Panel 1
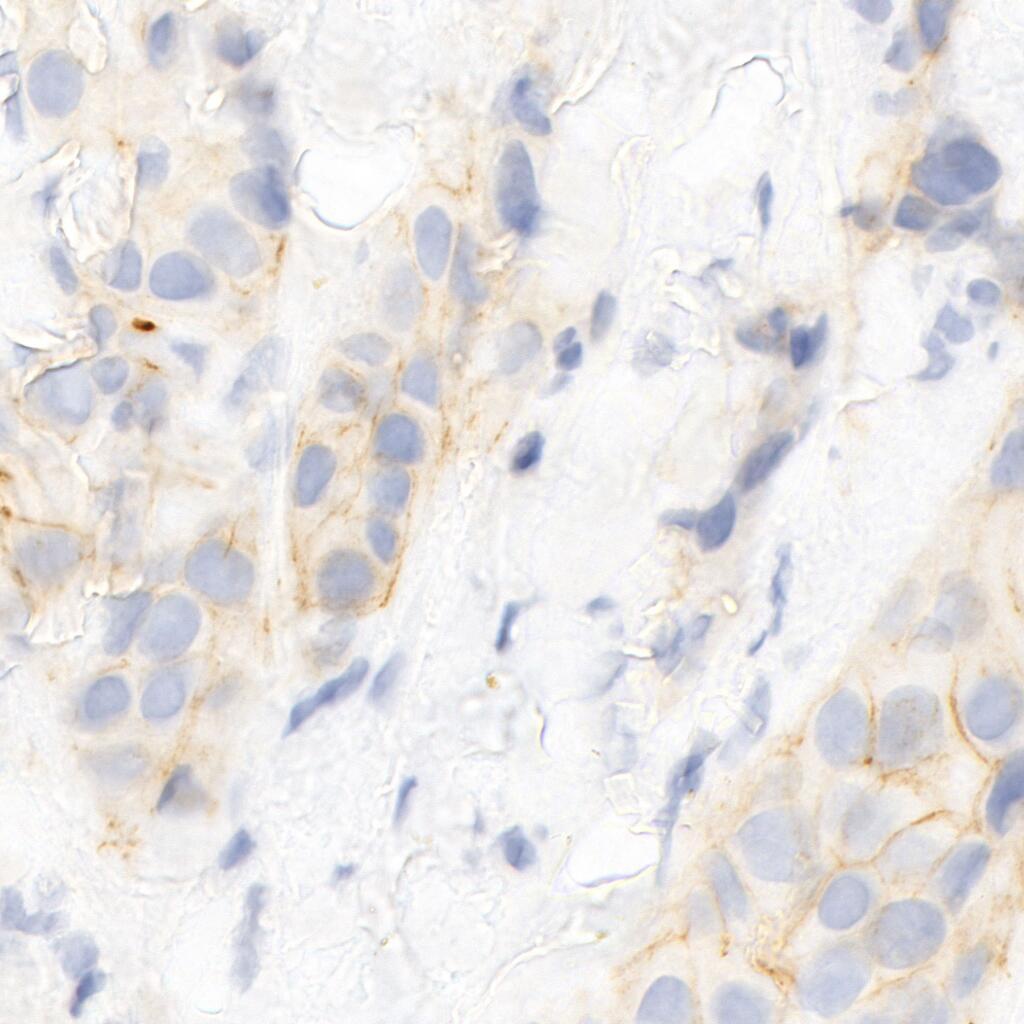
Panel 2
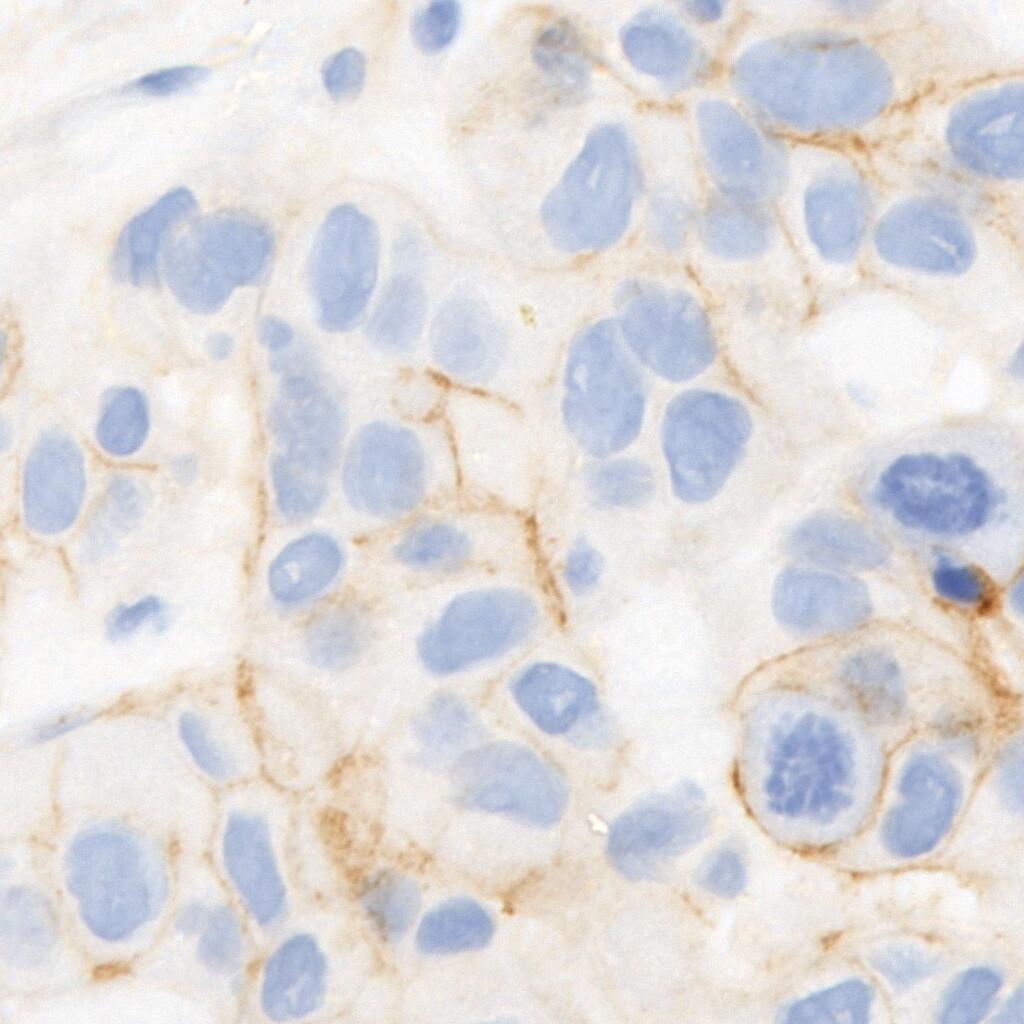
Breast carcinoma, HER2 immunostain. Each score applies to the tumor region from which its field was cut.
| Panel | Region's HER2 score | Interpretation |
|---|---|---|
| 1 | 1+ | negative |
| 2 | 1+ | negative |